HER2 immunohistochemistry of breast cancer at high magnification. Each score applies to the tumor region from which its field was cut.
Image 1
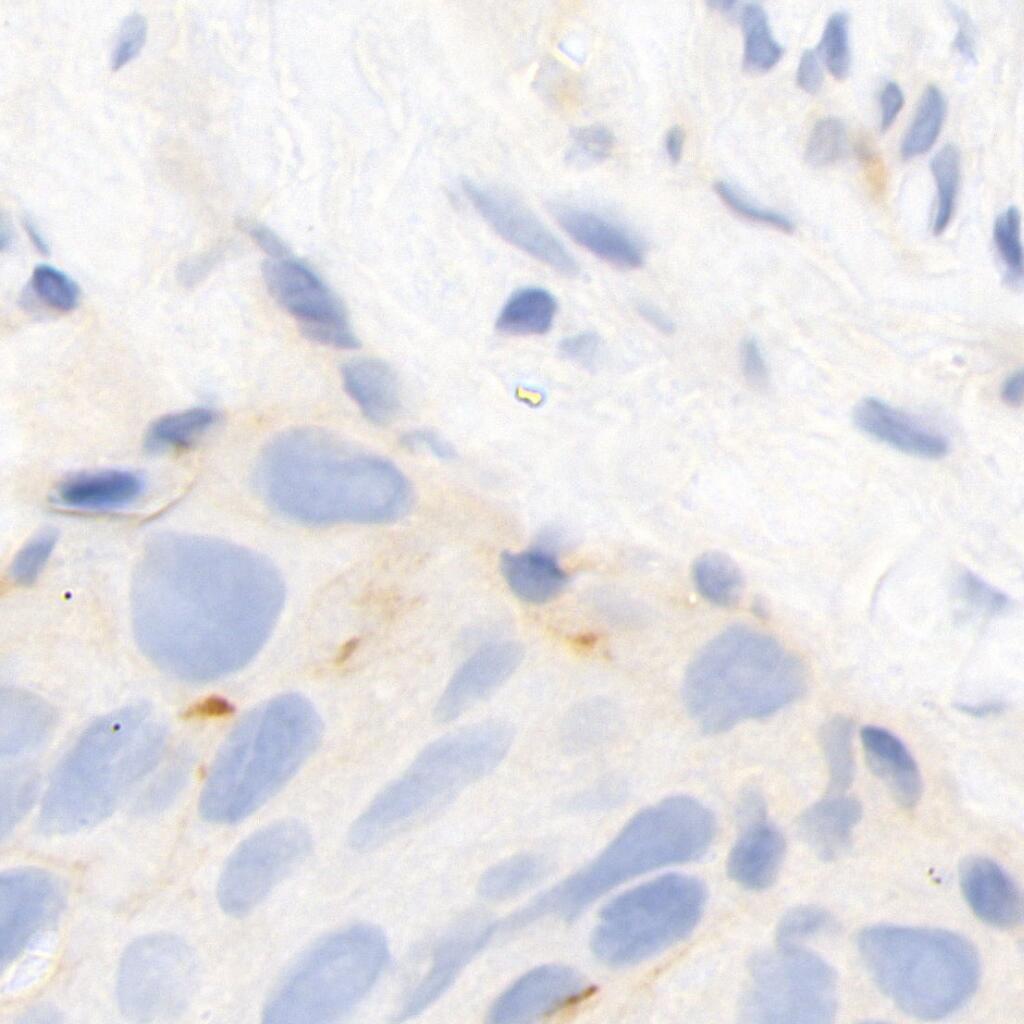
The region is negative for HER2 by immunohistochemistry (score 0).
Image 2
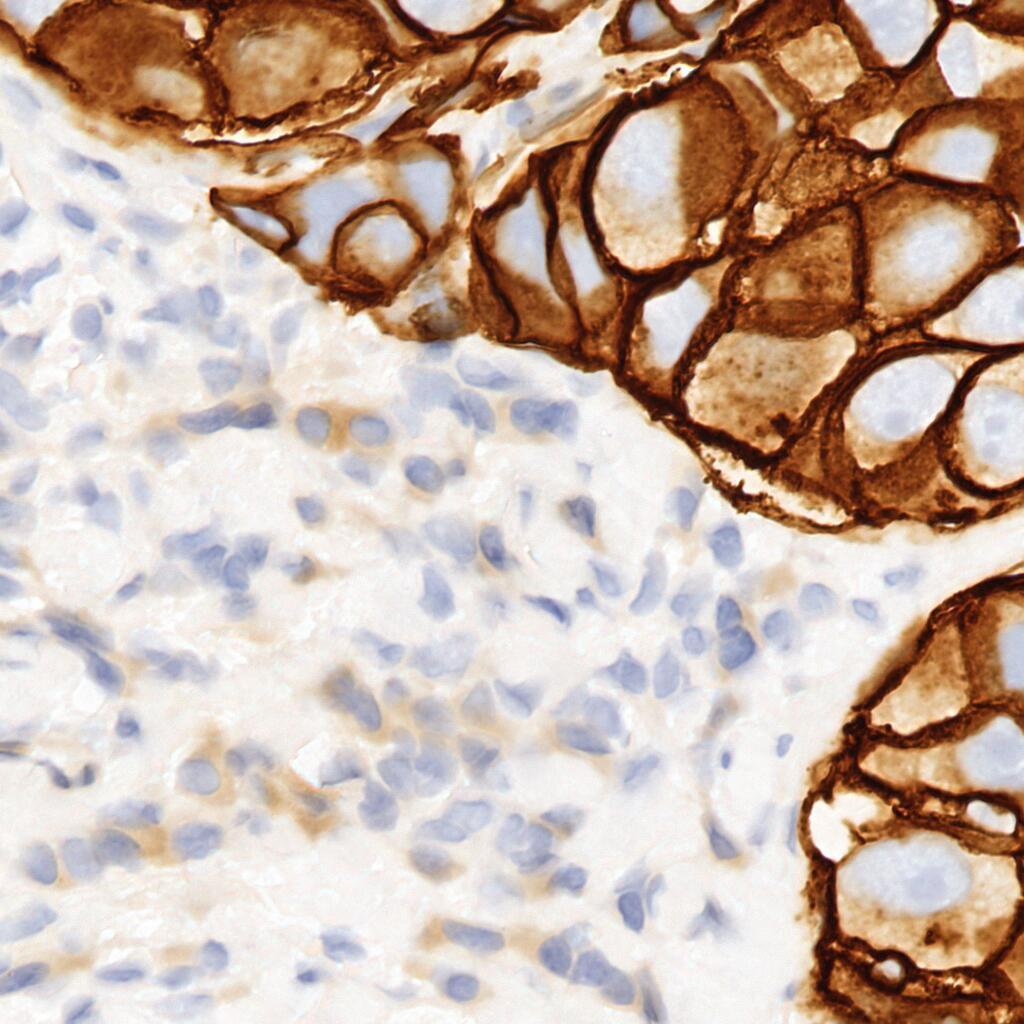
IHC score of the tumor region: 3+ (positive).